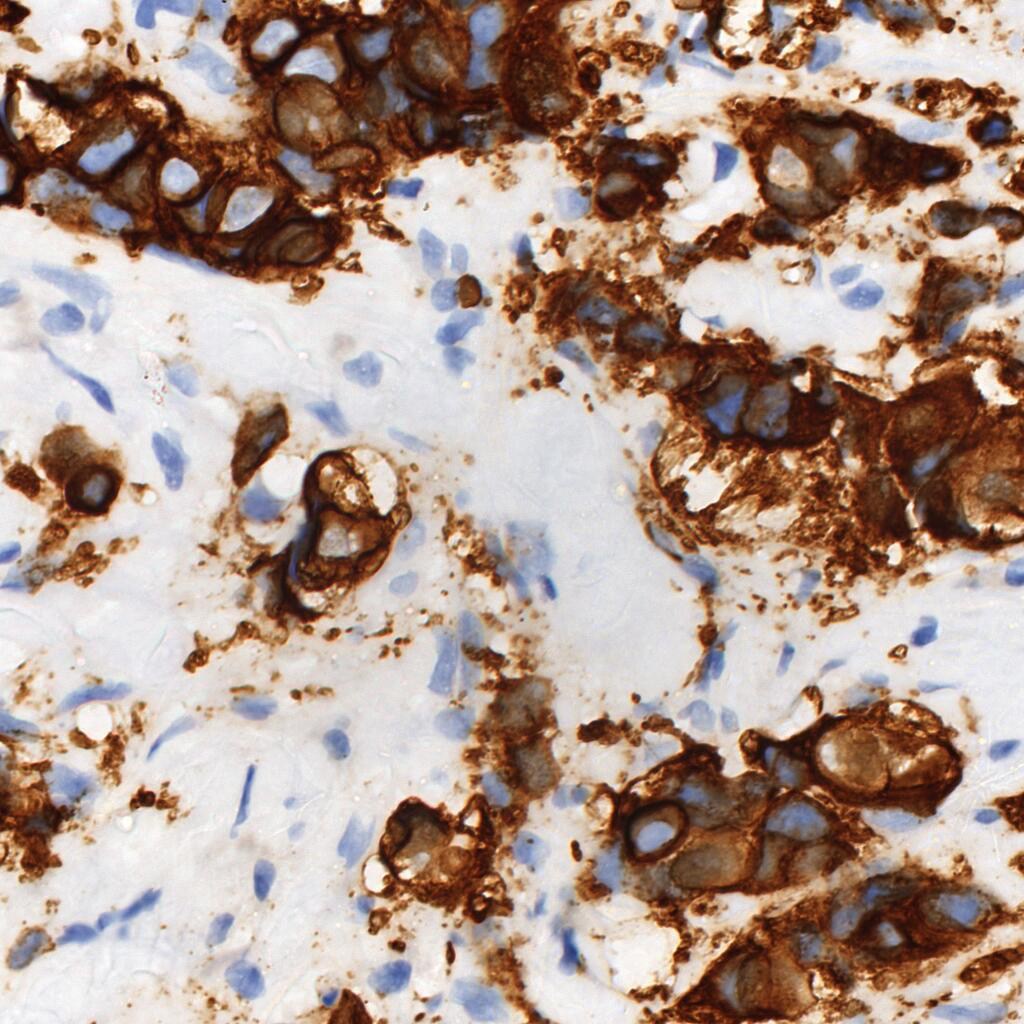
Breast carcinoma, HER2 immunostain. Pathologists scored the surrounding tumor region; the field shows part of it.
Region's HER2 IHC score: 3+
Interpretation: positive